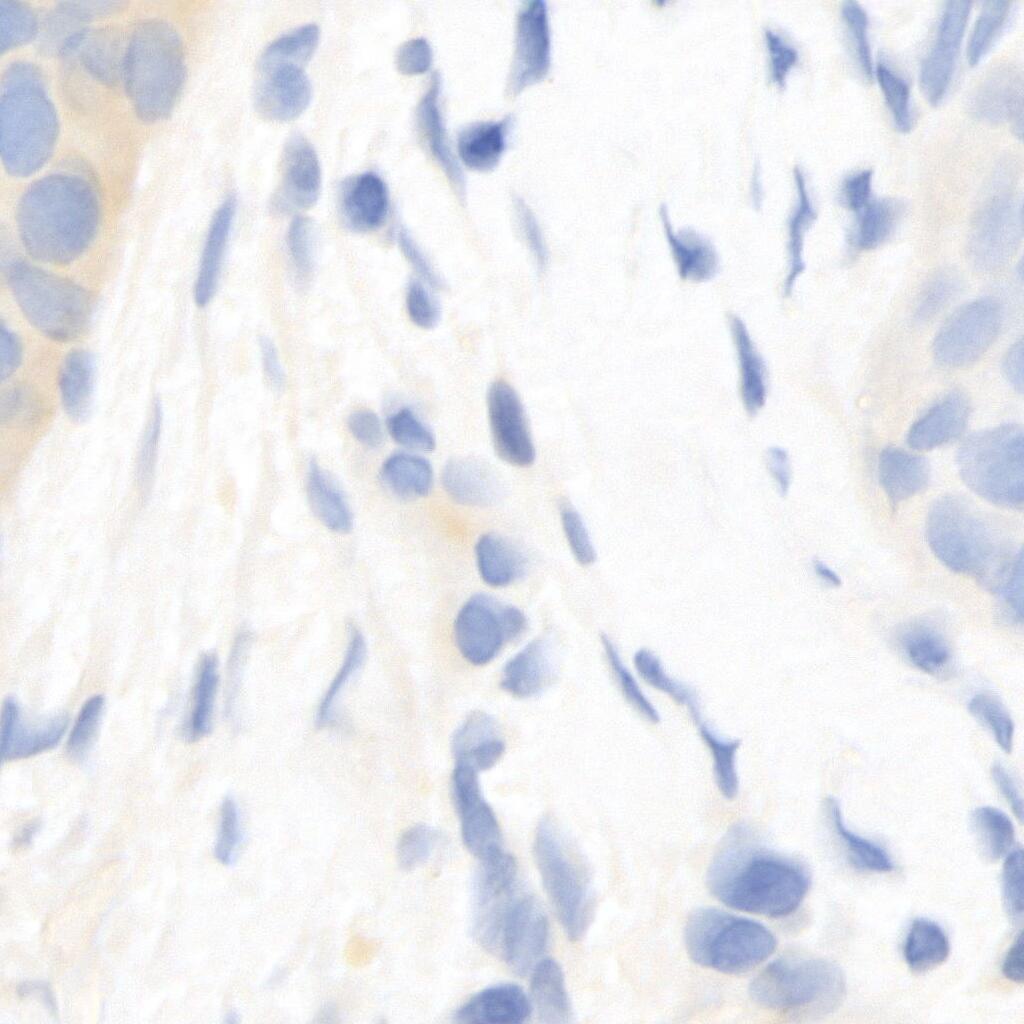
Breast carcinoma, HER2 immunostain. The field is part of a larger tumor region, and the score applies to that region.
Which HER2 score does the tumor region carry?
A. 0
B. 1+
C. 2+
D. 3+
A. 0